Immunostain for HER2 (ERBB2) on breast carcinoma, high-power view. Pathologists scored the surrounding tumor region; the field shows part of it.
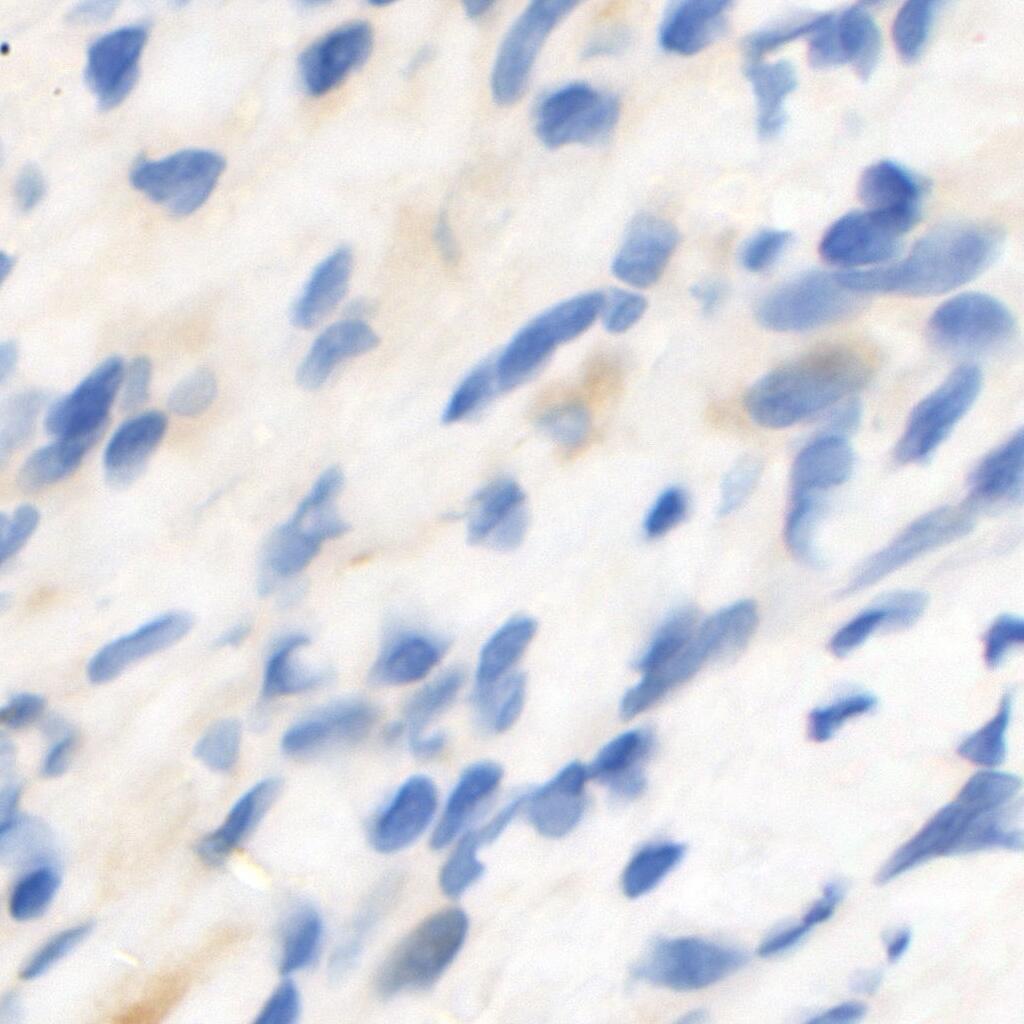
Region's HER2 IHC score: 0
Interpretation: negative